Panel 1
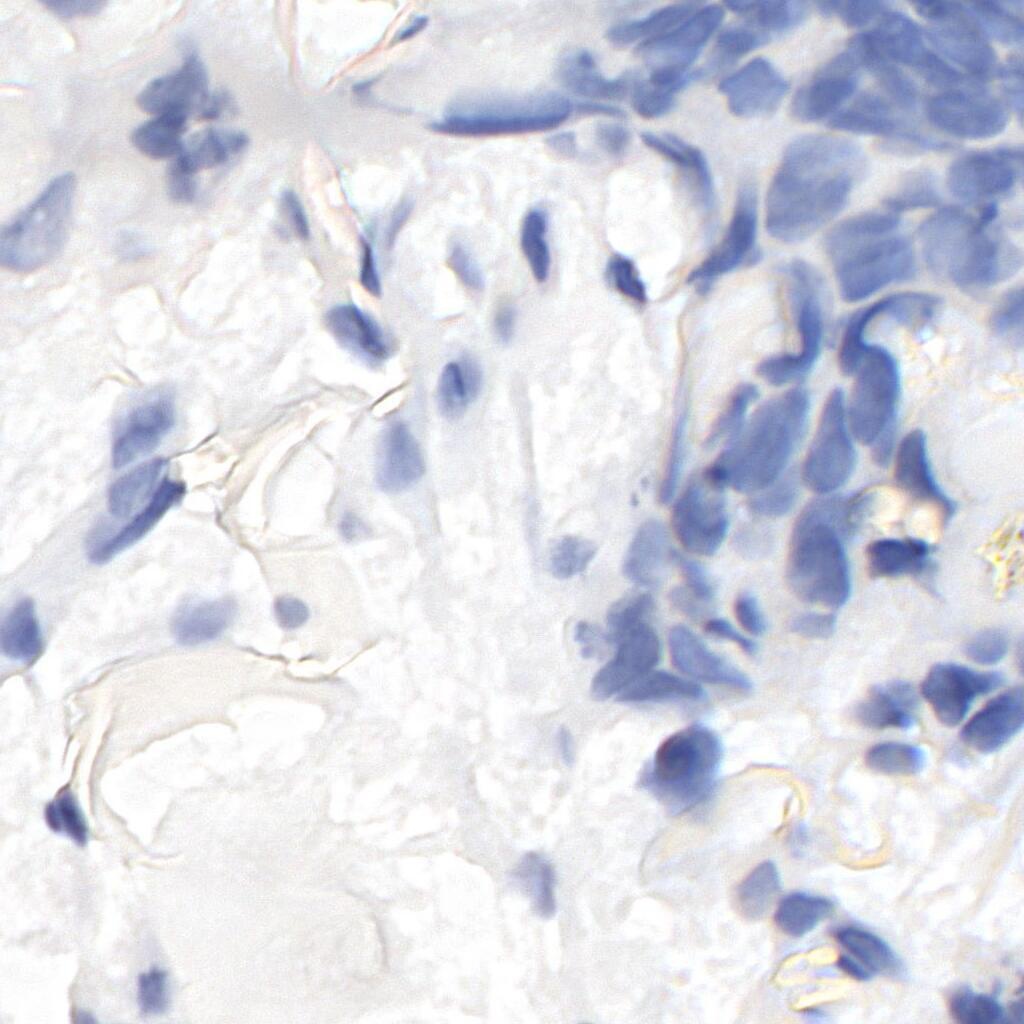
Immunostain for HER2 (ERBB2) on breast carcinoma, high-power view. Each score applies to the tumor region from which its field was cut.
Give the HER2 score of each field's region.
HER2 score of the region: 0, negative.
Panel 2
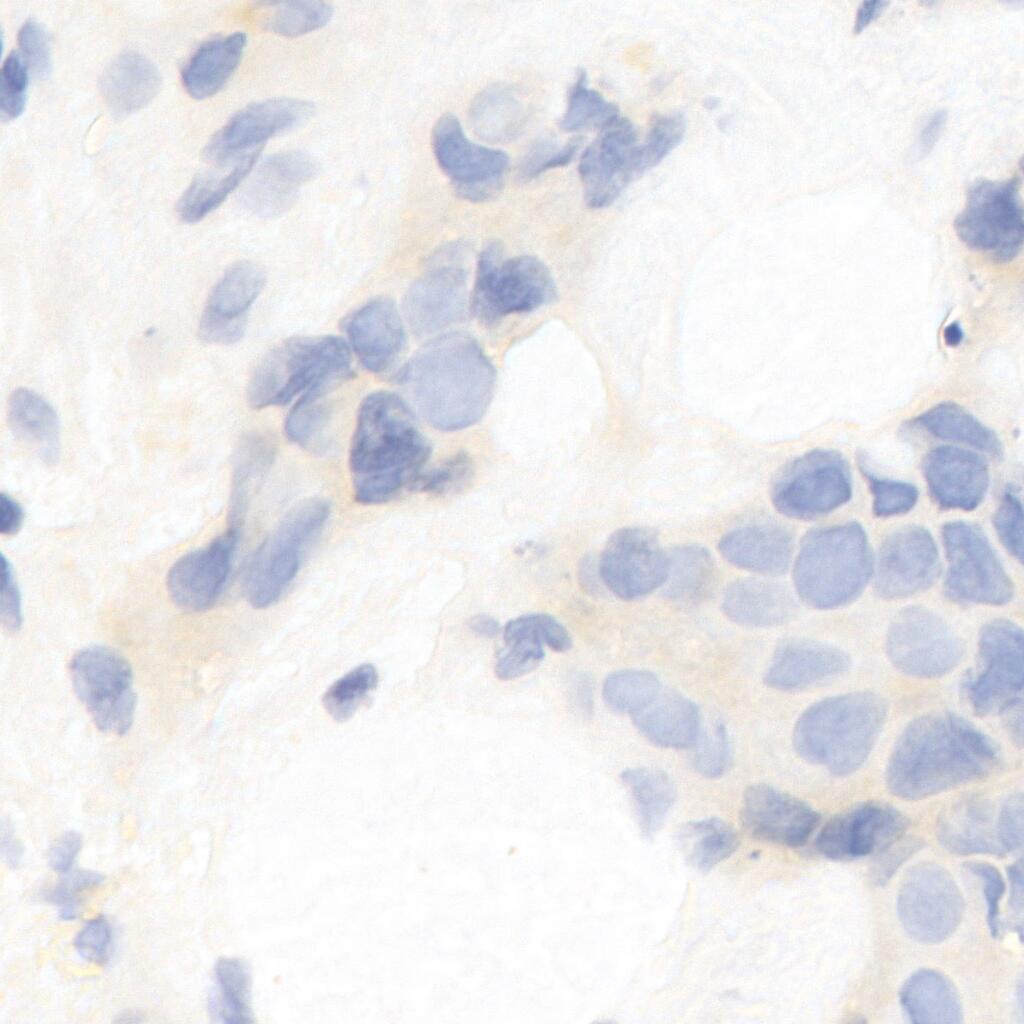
The region scores 0, which is negative.